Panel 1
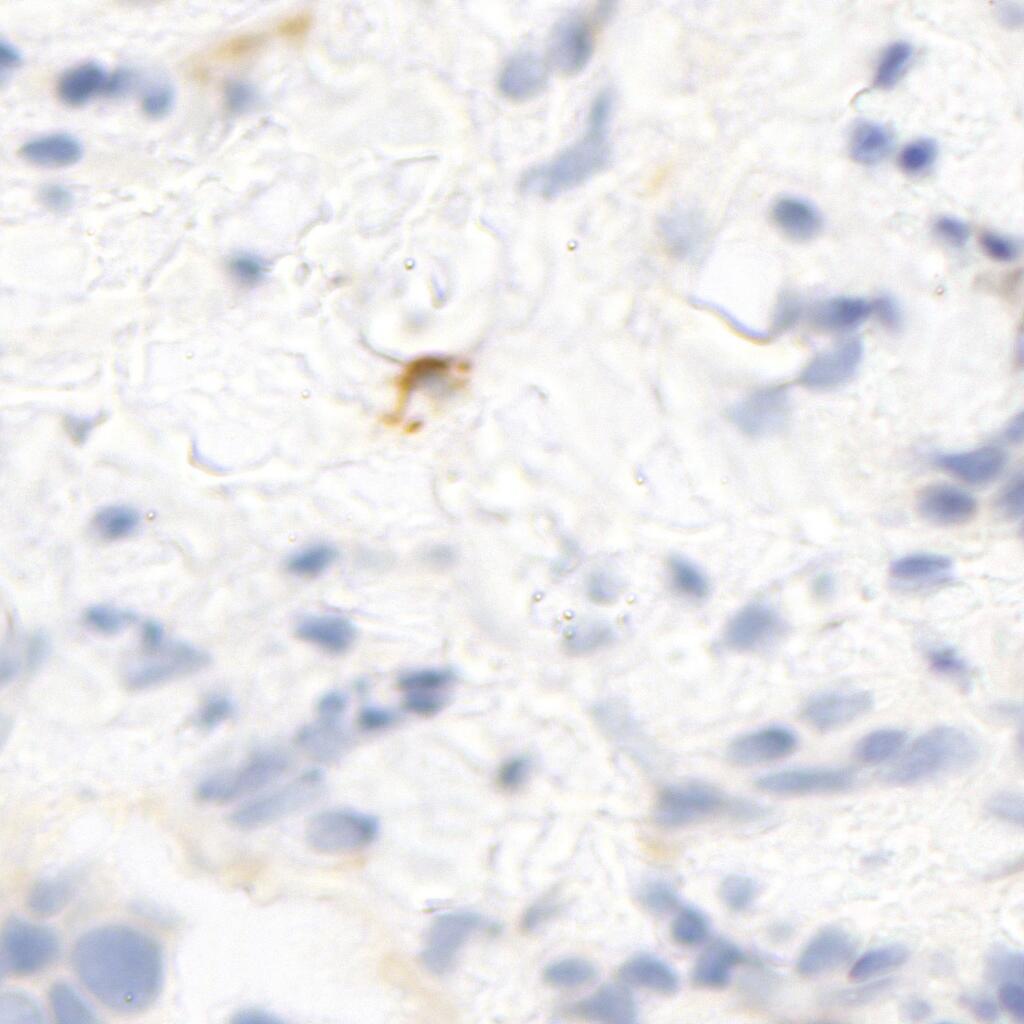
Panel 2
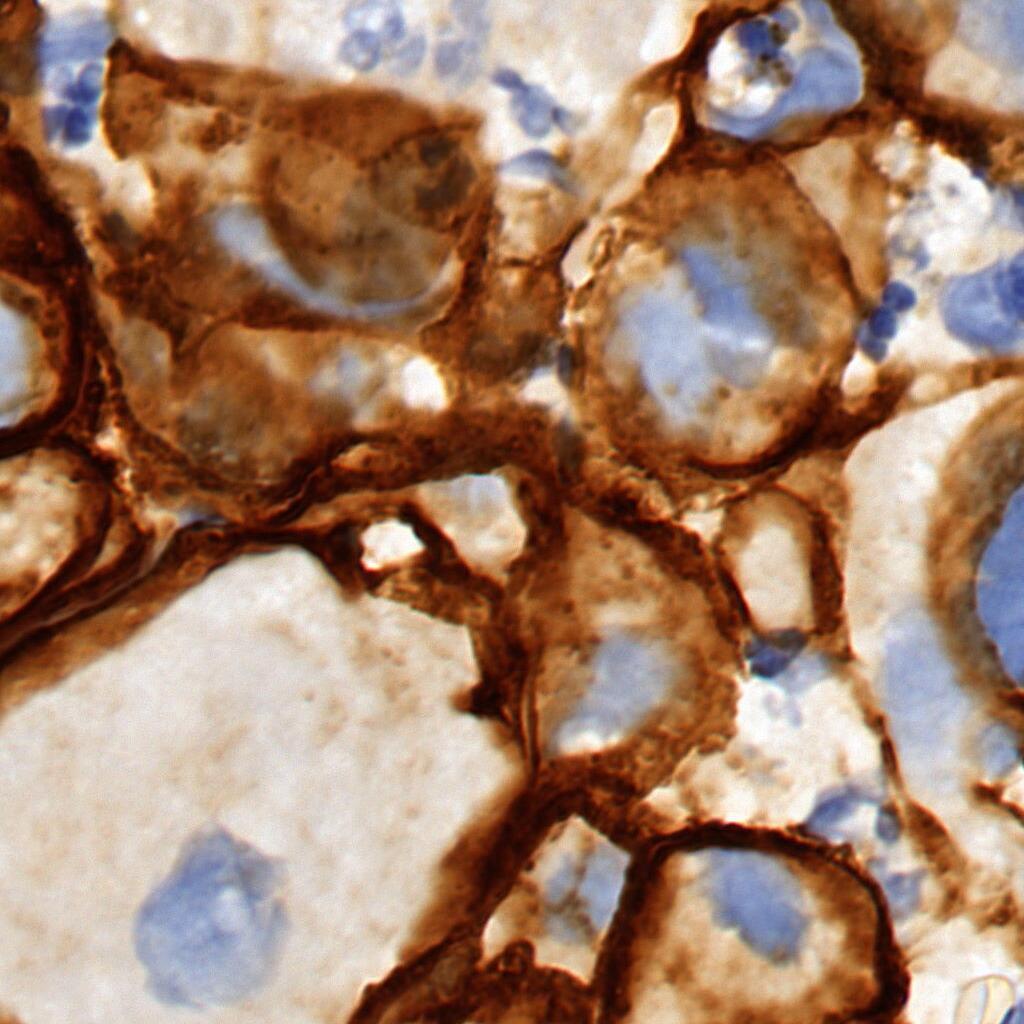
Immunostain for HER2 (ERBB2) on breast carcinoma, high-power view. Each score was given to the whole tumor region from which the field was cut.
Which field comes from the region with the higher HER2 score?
The region of Panel 2 (3+) scores higher than the region of Panel 1 (0).
Panel 1: negative.
Panel 2: positive.